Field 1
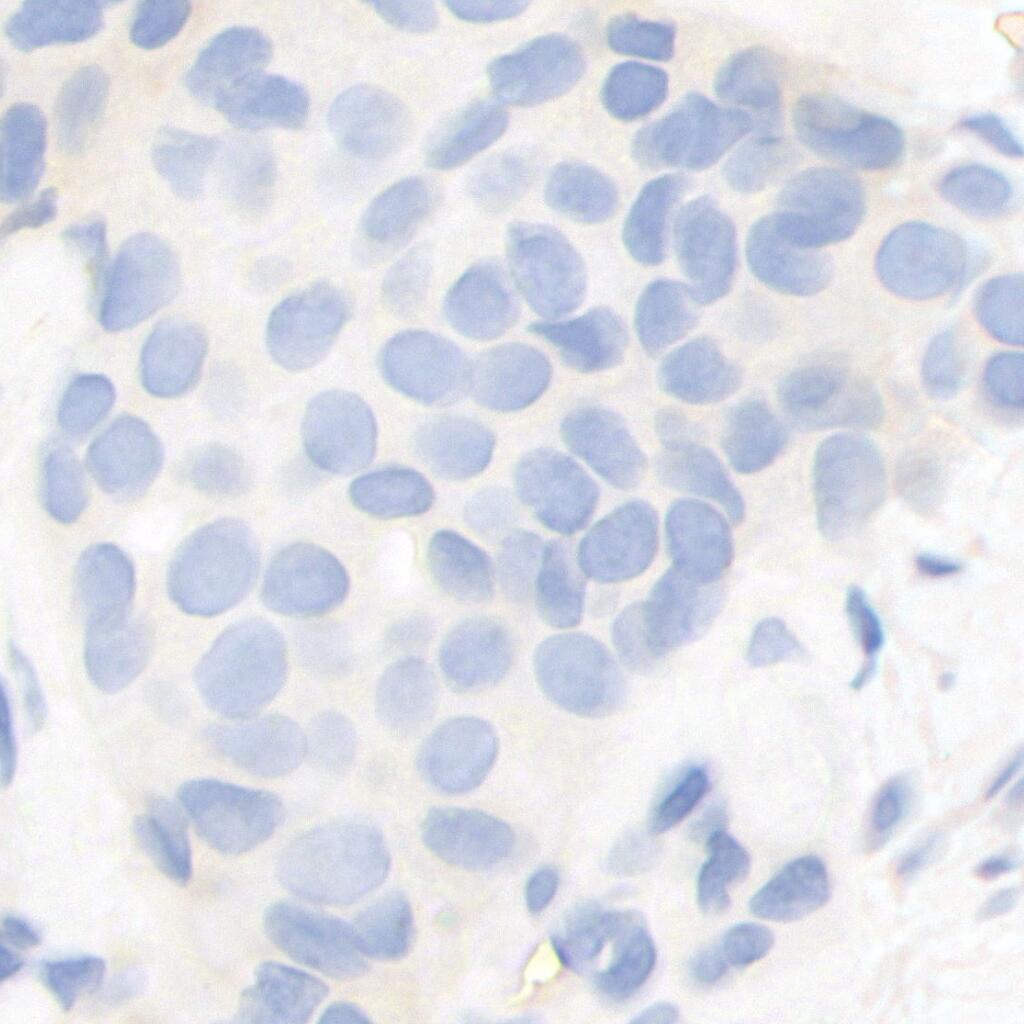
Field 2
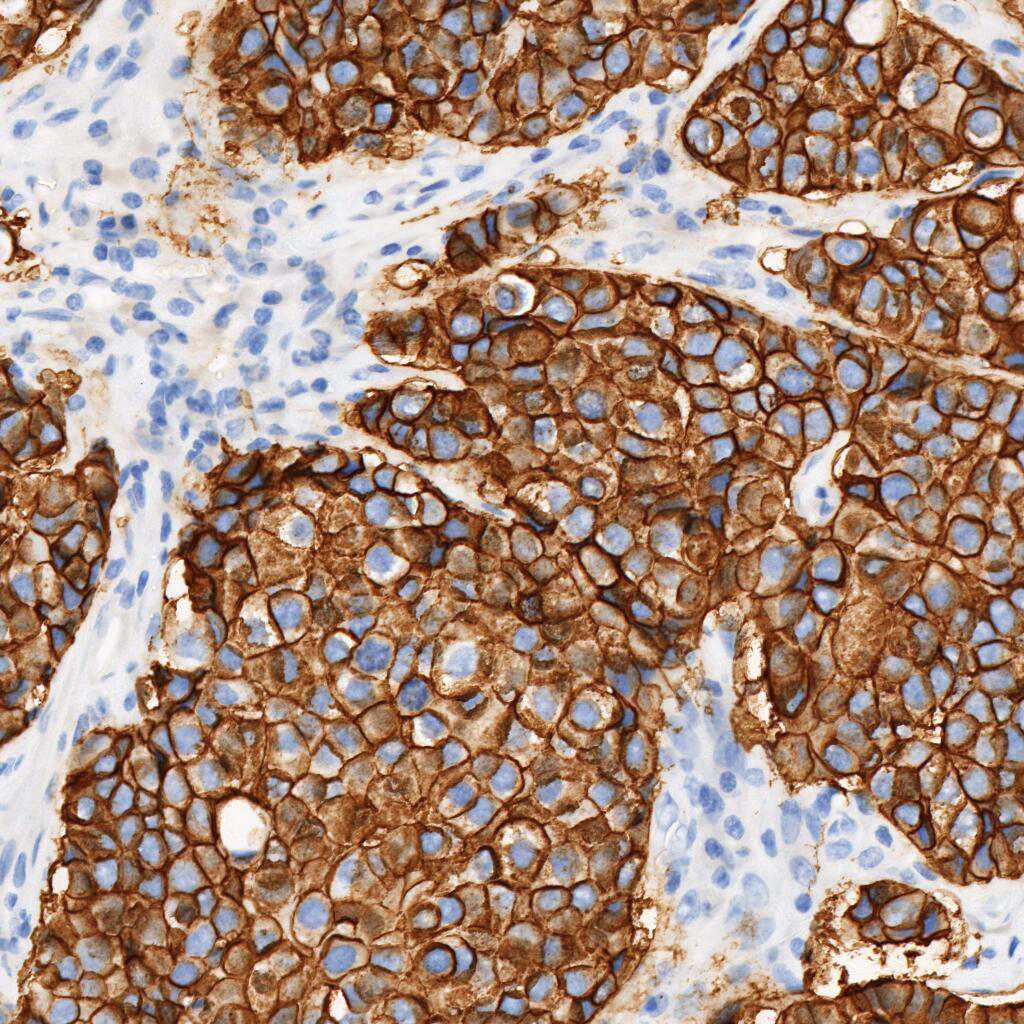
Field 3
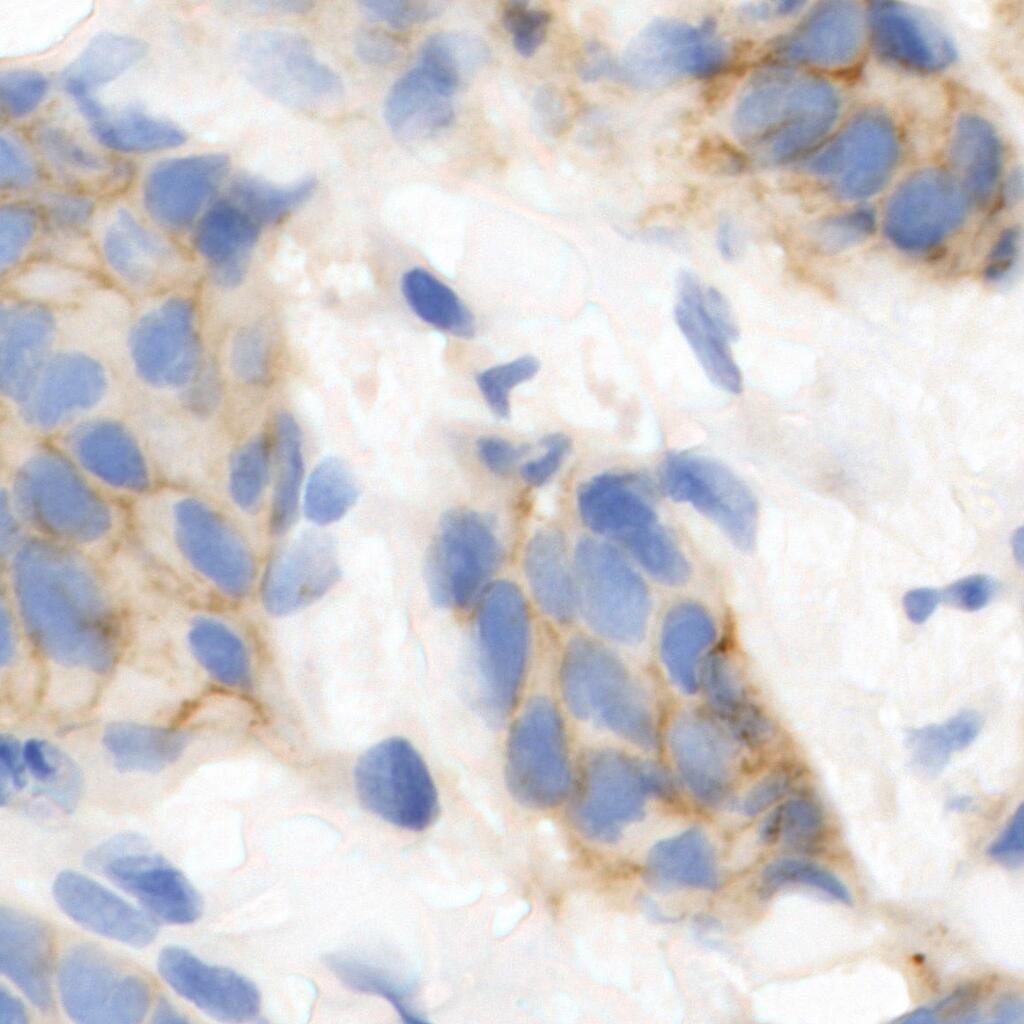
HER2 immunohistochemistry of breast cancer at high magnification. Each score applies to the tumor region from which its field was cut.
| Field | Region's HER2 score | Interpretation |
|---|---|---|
| 1 | 0 | negative |
| 2 | 3+ | positive |
| 3 | 1+ | negative |